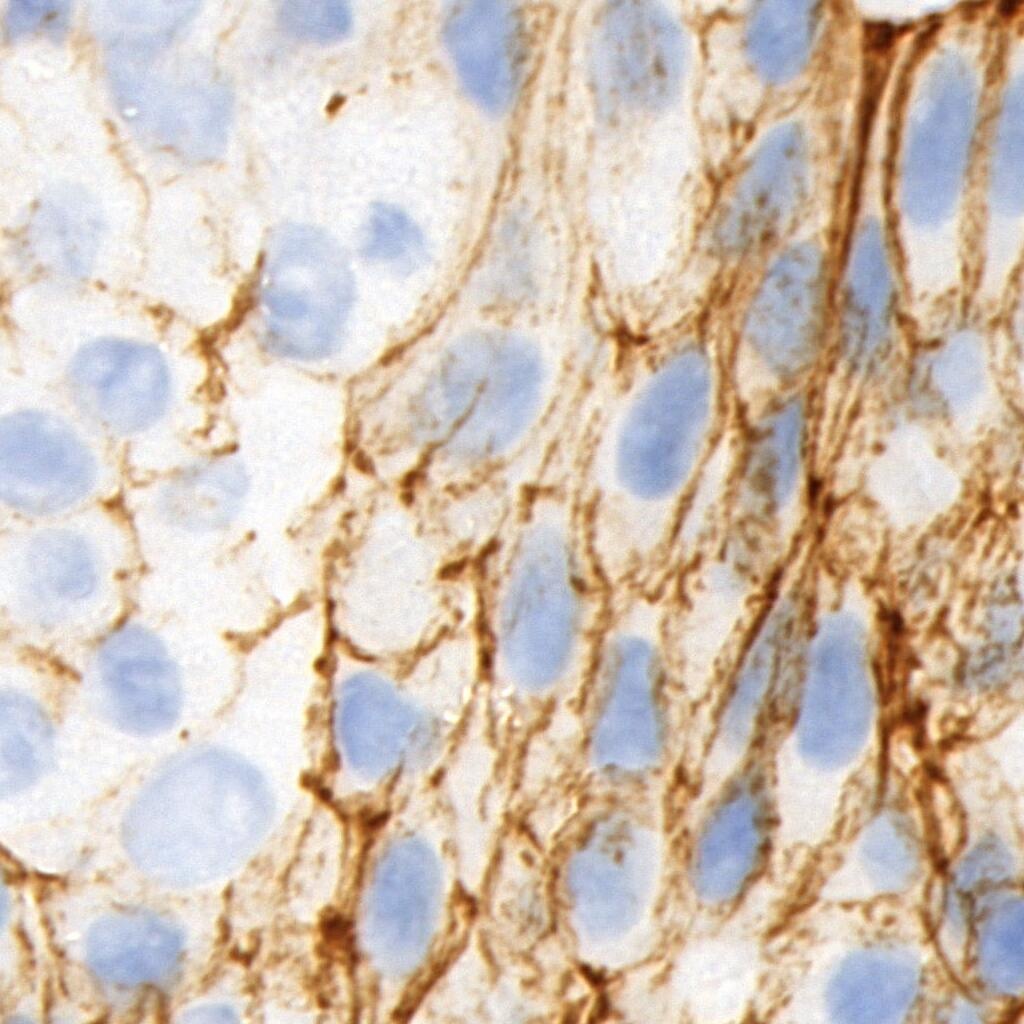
HER2 IHC of a breast tumor.
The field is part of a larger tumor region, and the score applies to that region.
IHC score of the tumor region: 2+ (equivocal).